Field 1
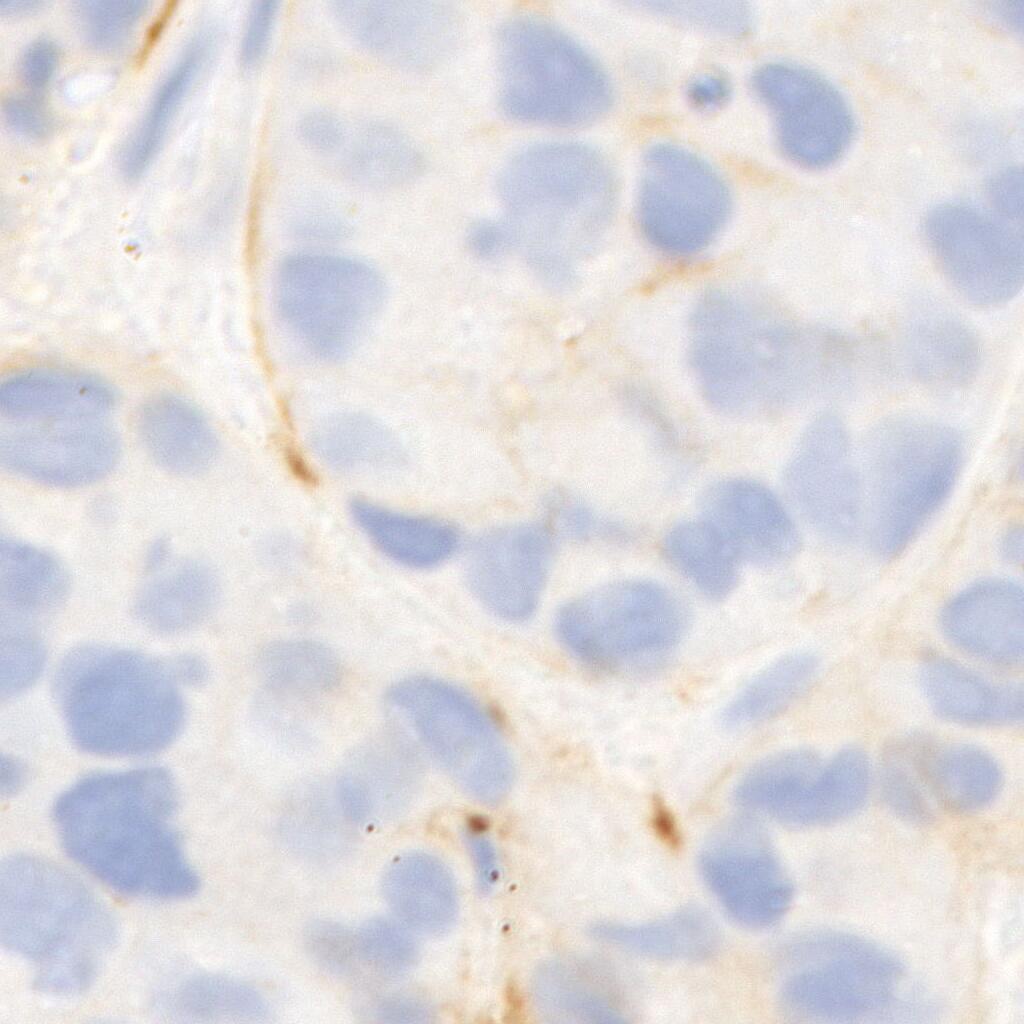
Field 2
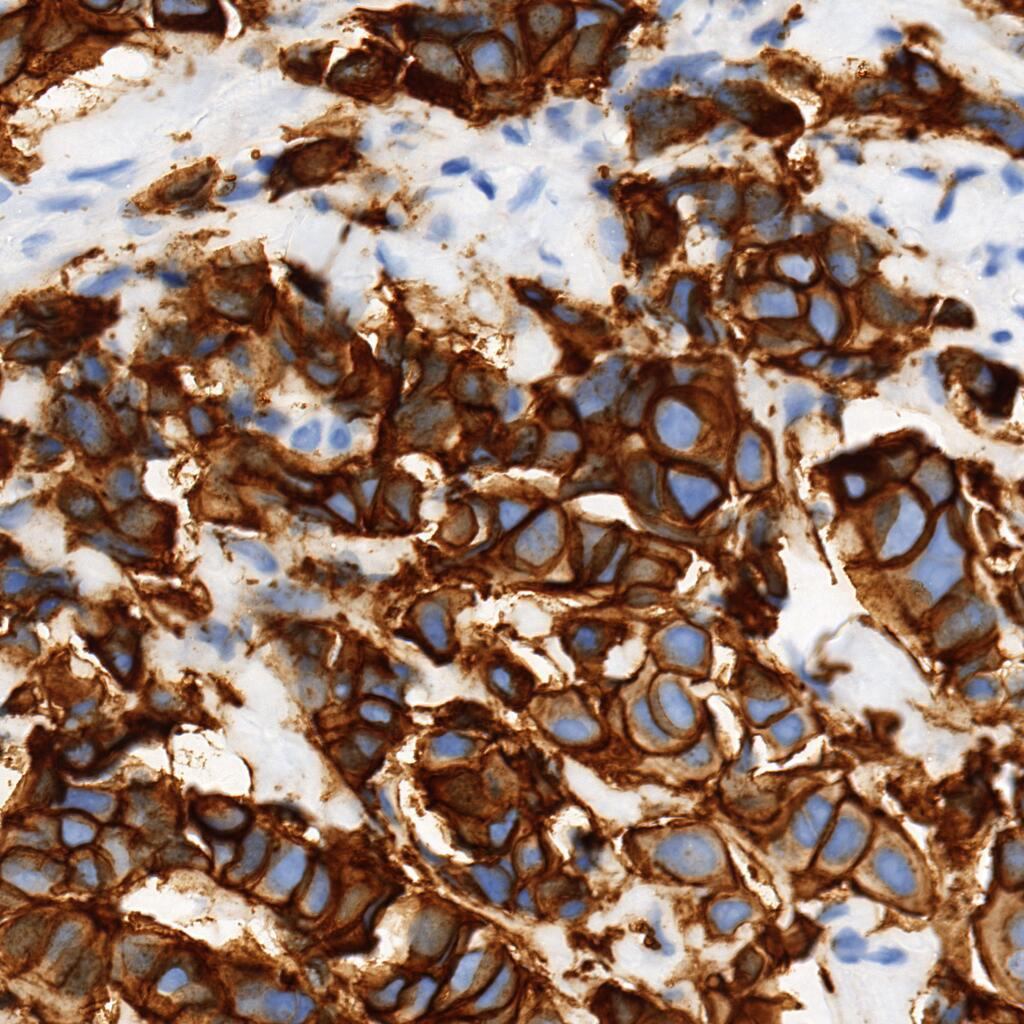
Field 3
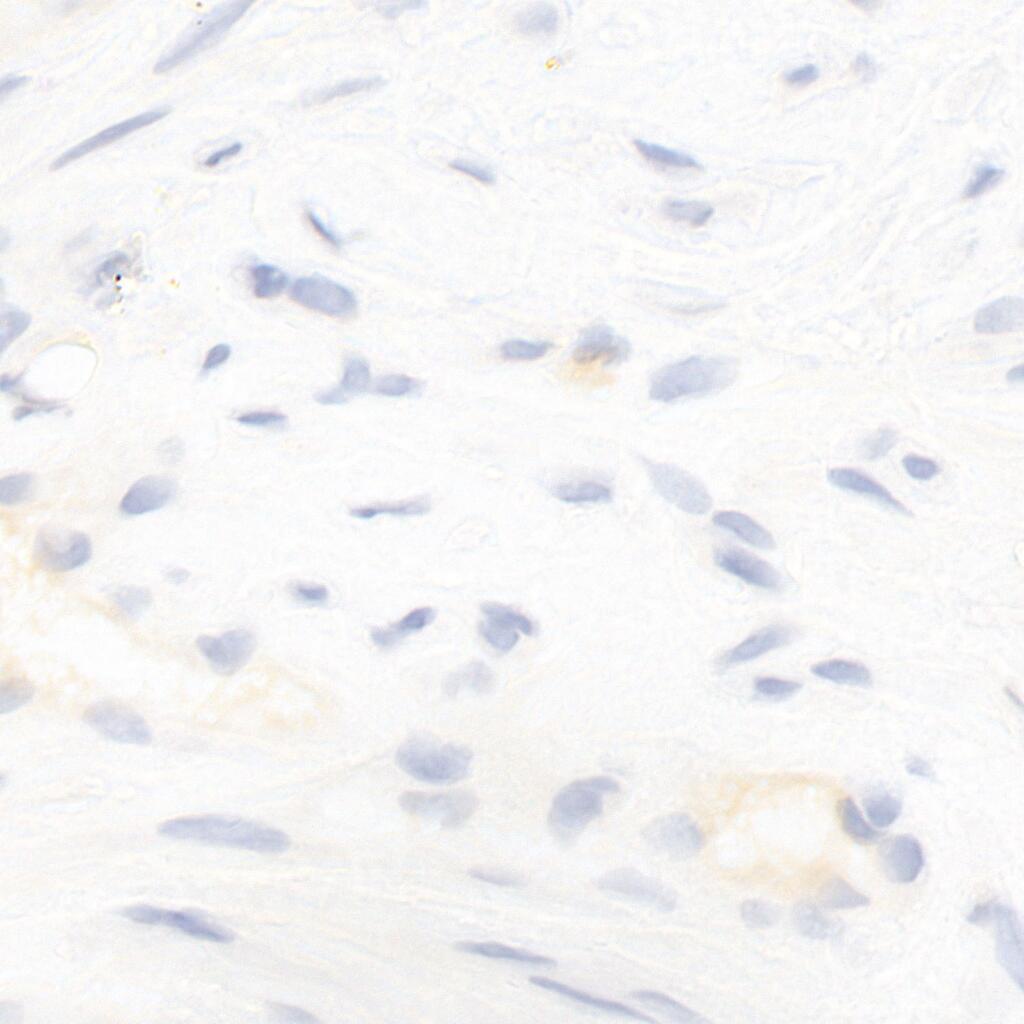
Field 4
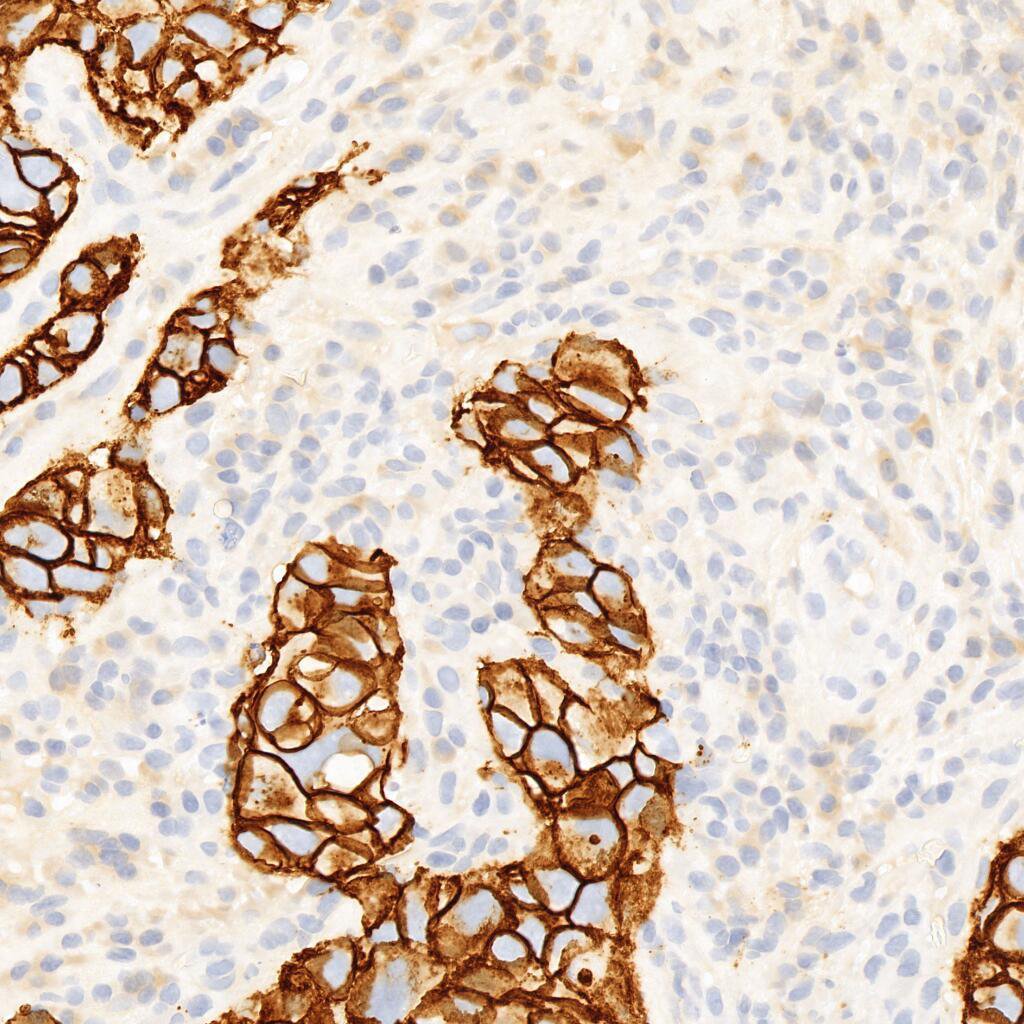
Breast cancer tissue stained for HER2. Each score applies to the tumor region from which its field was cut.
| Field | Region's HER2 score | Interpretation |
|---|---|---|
| 1 | 1+ | negative |
| 2 | 3+ | positive |
| 3 | 0 | negative |
| 4 | 3+ | positive |